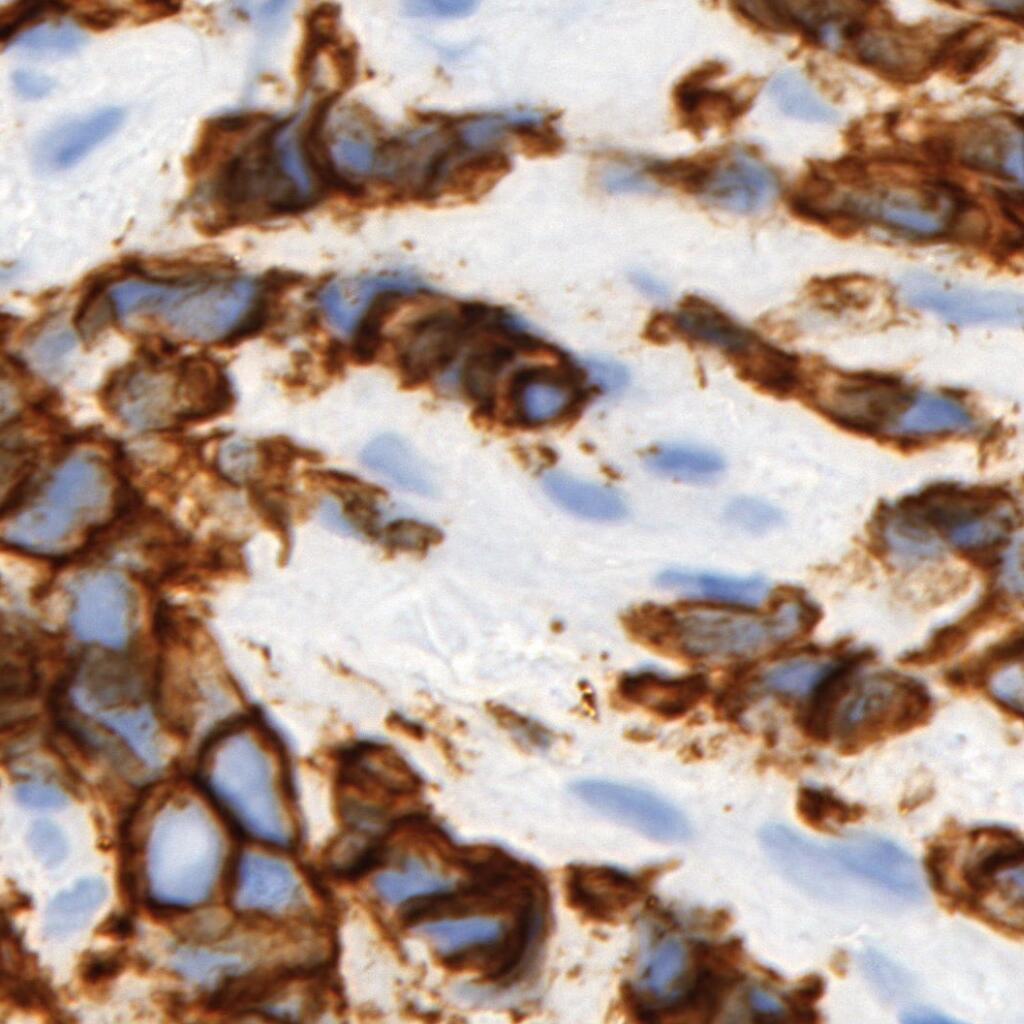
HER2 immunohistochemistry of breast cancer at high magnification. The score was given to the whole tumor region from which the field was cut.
The region scores 3+, which is positive. A patient's HER2 score is read over the whole tumor, not one field.